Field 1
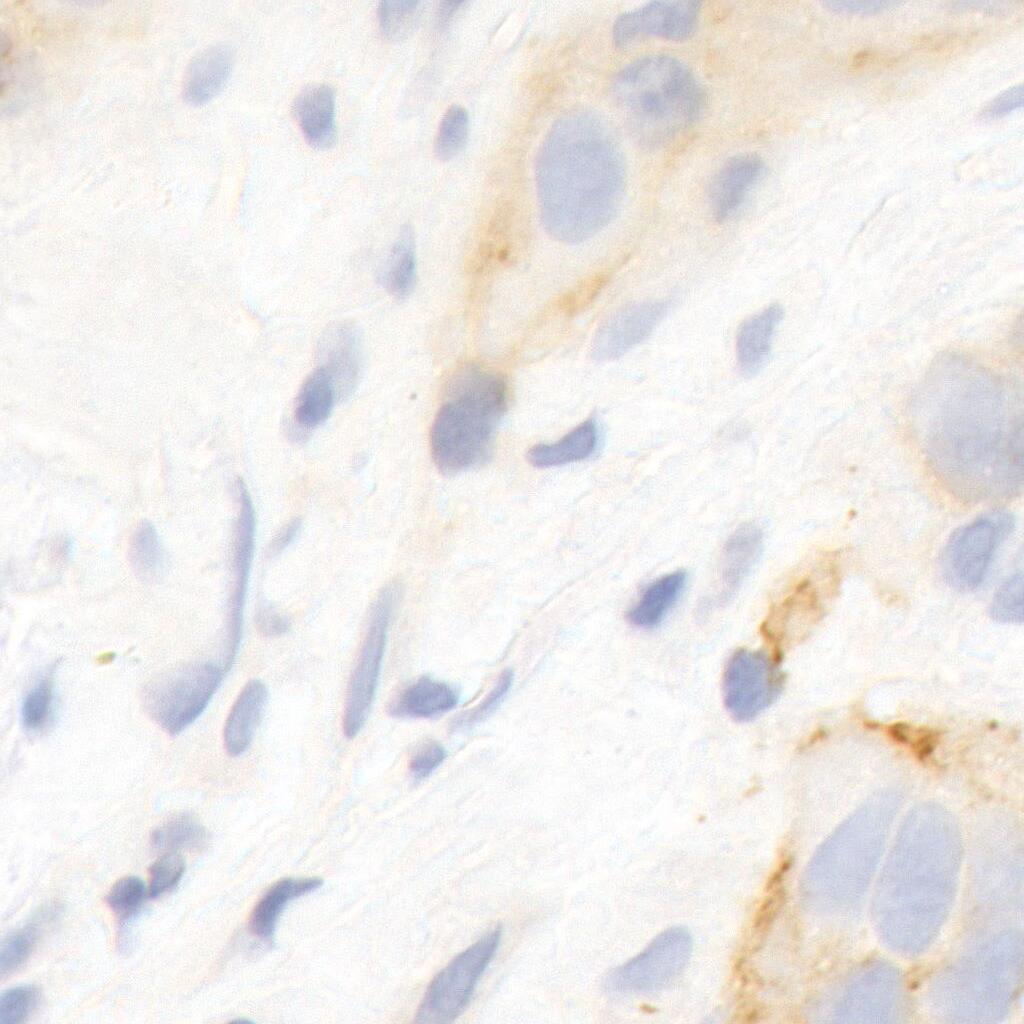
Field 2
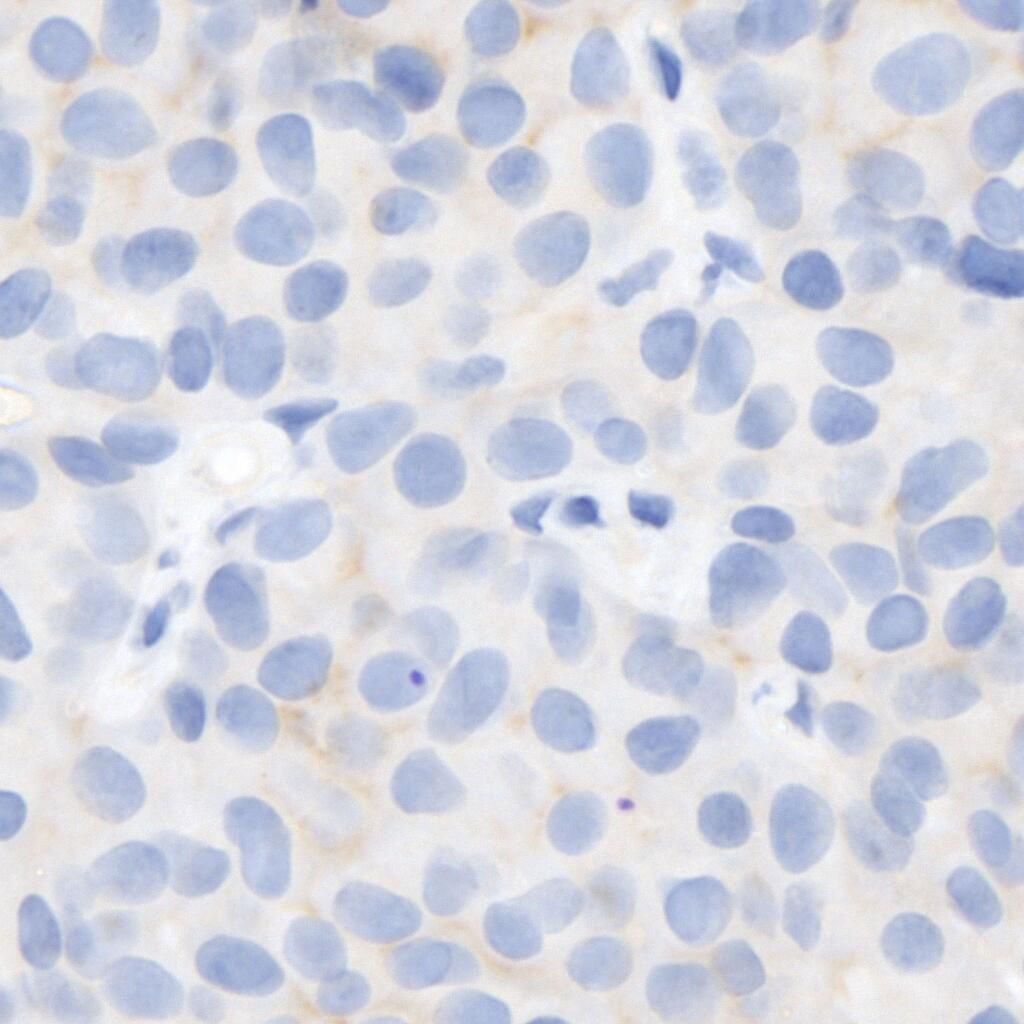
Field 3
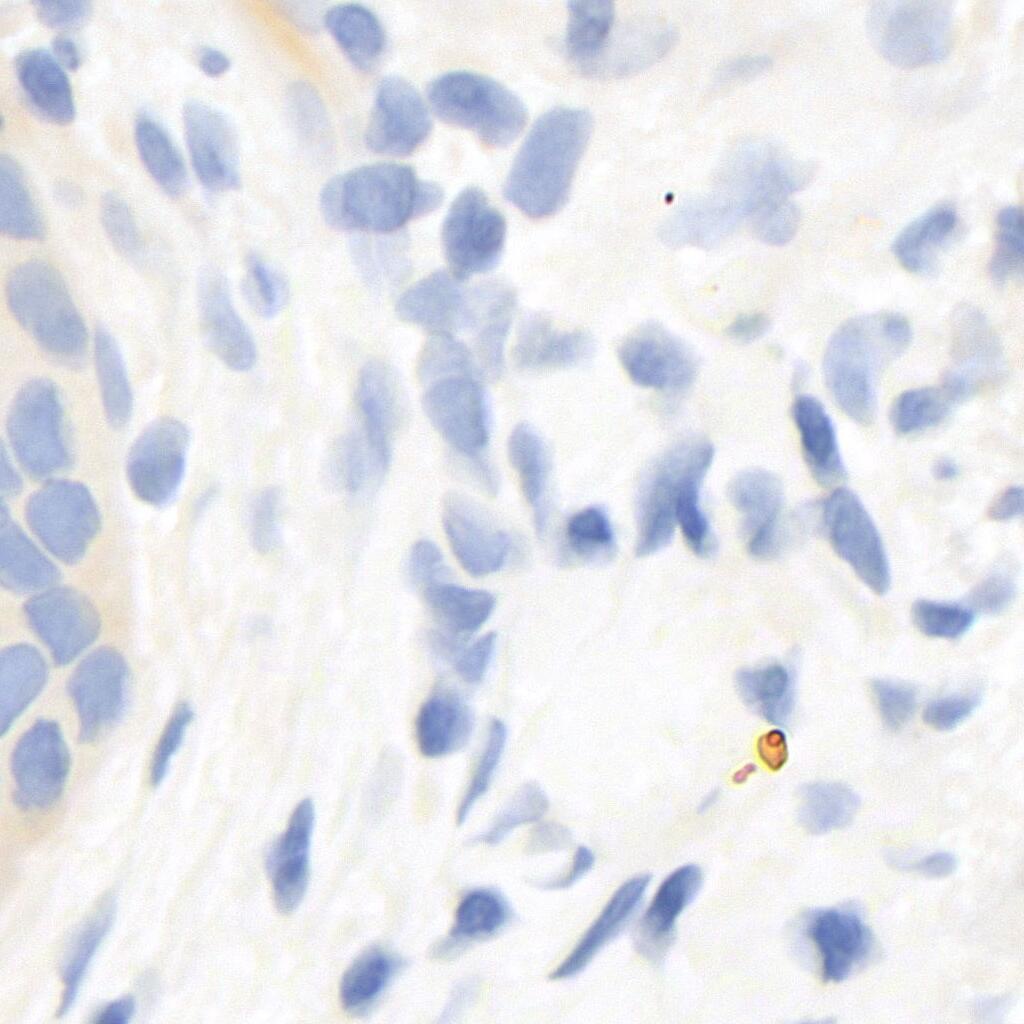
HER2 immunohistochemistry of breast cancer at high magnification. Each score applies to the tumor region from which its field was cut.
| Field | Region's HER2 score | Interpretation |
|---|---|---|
| 1 | 1+ | negative |
| 2 | 0 | negative |
| 3 | 0 | negative |